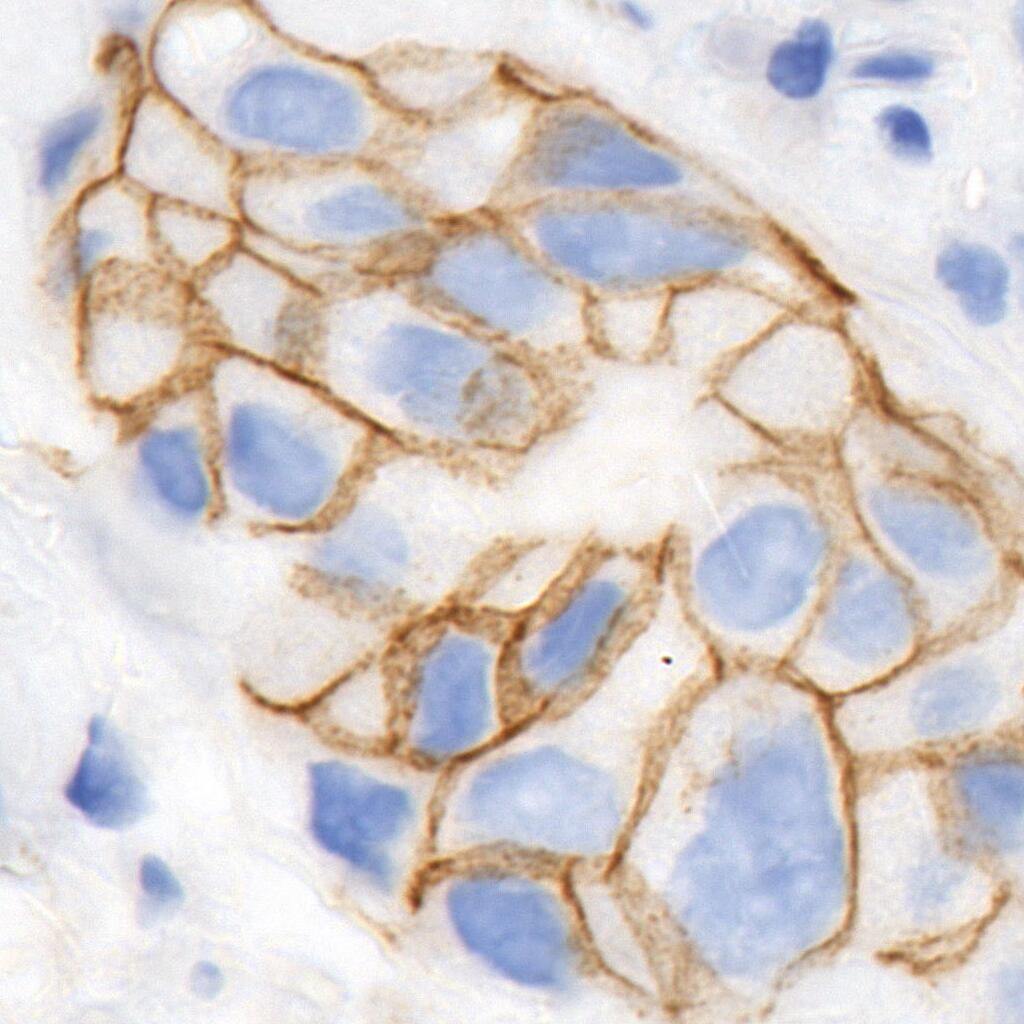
Breast cancer tissue stained for HER2.
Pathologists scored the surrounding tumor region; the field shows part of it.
HER2 score of the region: 2+
Interpretation: equivocal. In situ hybridization is needed.